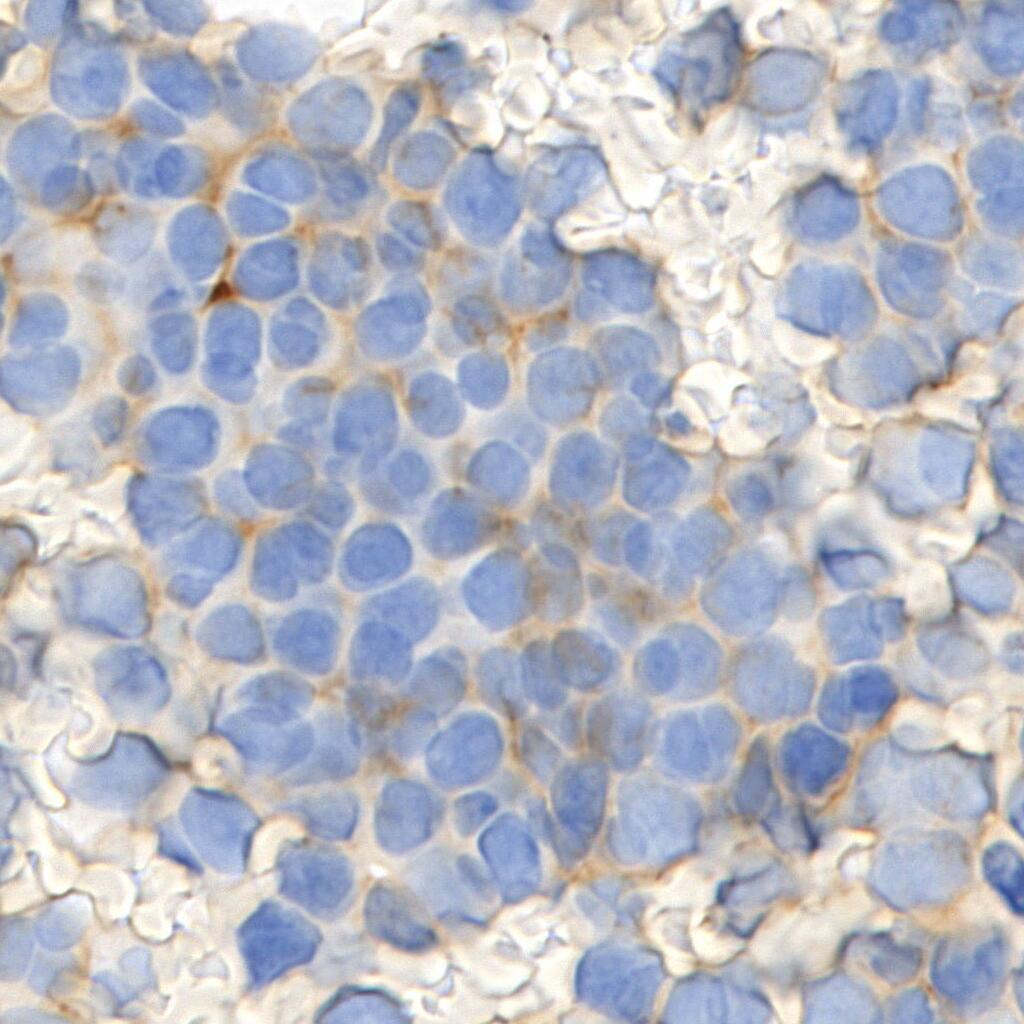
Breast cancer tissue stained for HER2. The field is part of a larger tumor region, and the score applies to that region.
{"region_her2_score": "1+", "interpretation": "negative"}